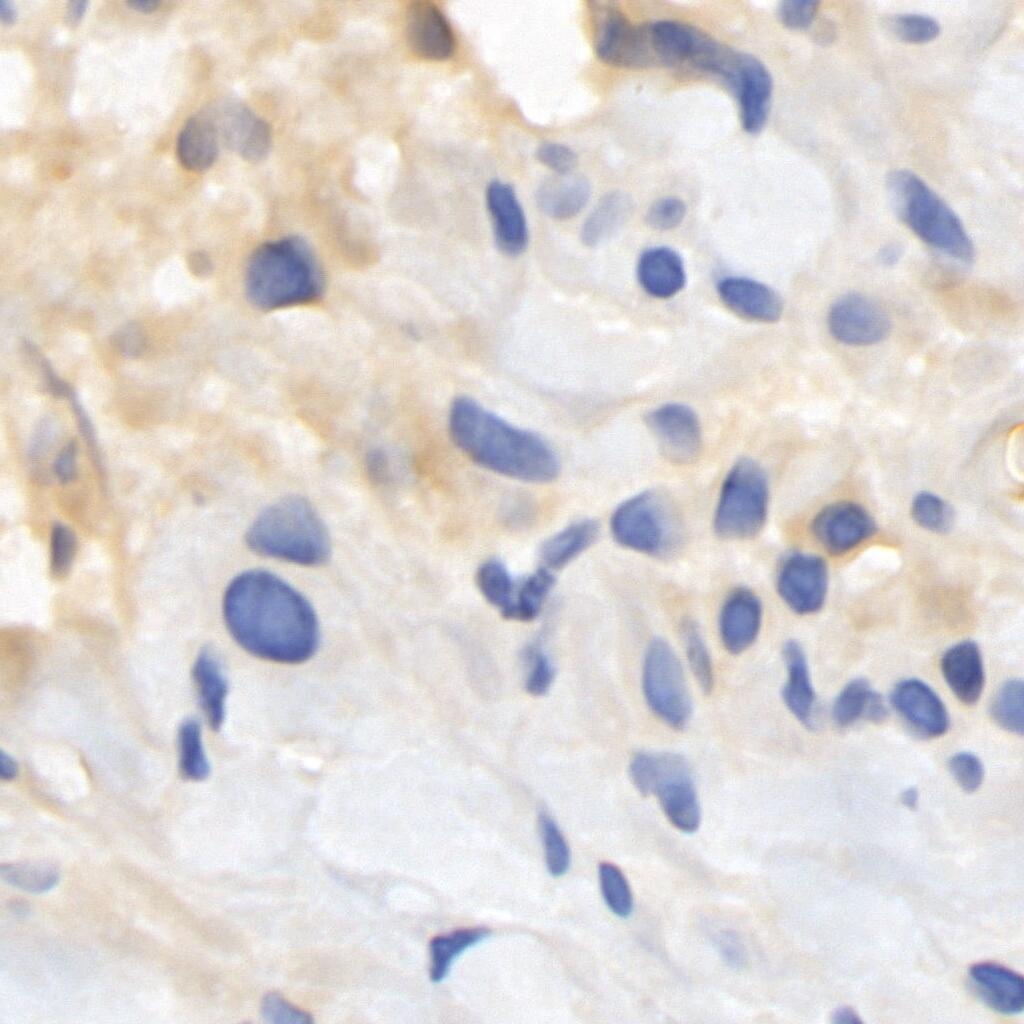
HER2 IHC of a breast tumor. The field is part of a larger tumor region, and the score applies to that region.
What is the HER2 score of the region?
HER2 score of the region: 0, negative.